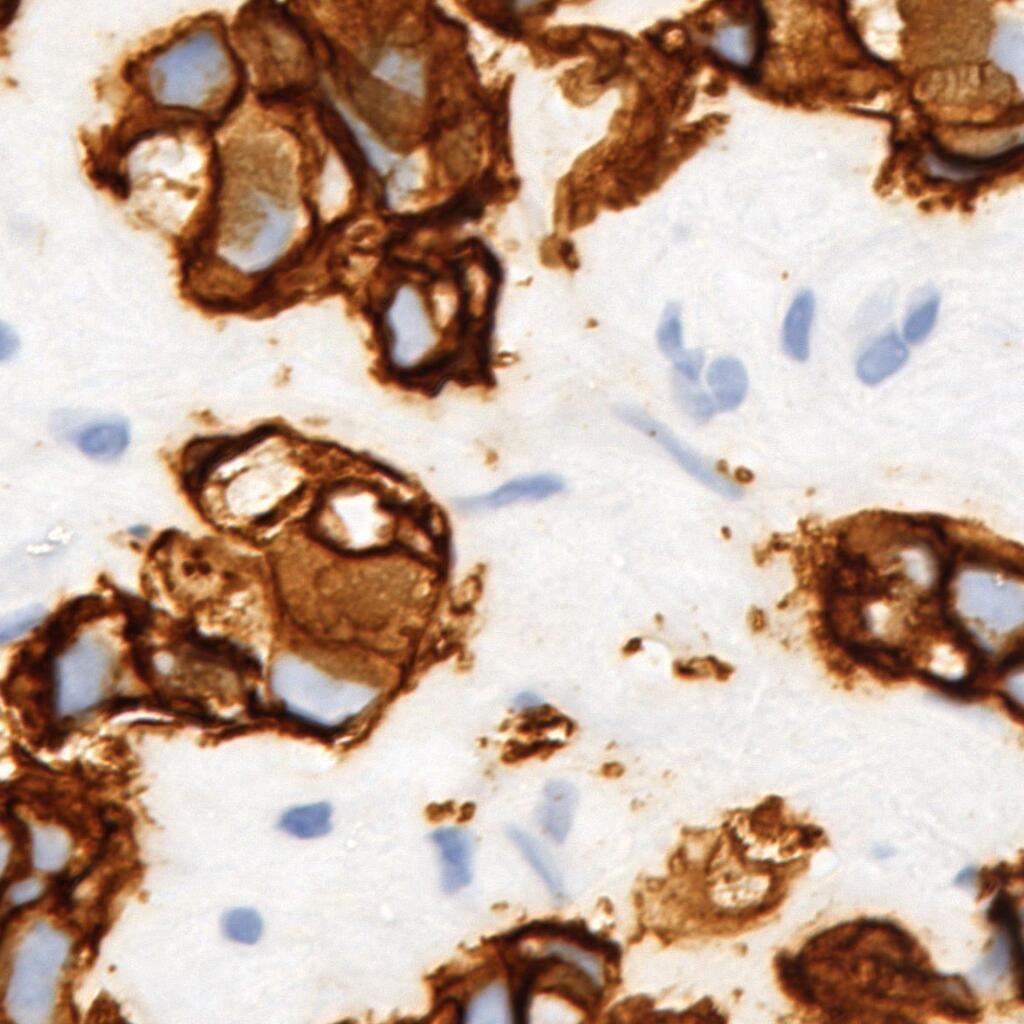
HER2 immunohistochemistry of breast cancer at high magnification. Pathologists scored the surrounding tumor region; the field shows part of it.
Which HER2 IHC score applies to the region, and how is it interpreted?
The region scores 3+, a score defined as strong, complete circumferential membrane staining in more than 10% of tumor cells. The result is positive. A patient's HER2 score is read over the whole tumor, not one field.